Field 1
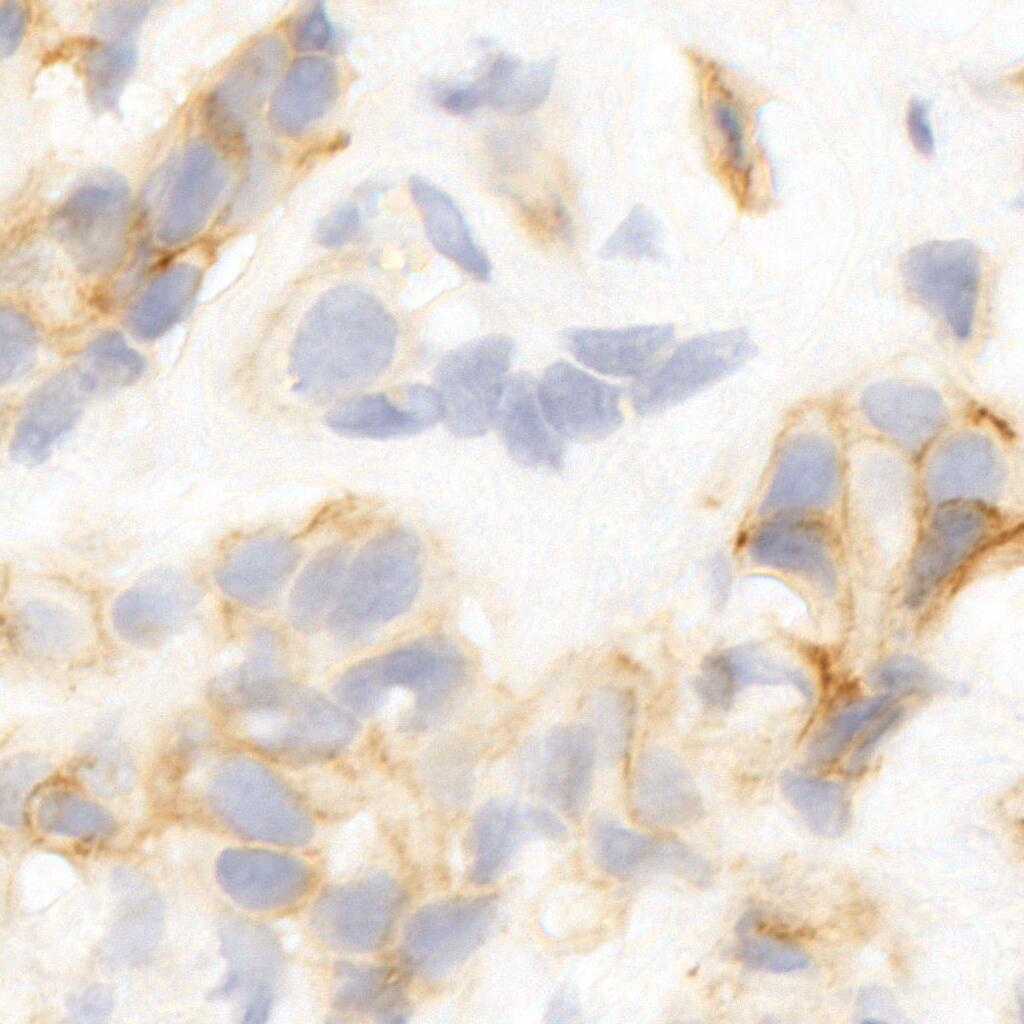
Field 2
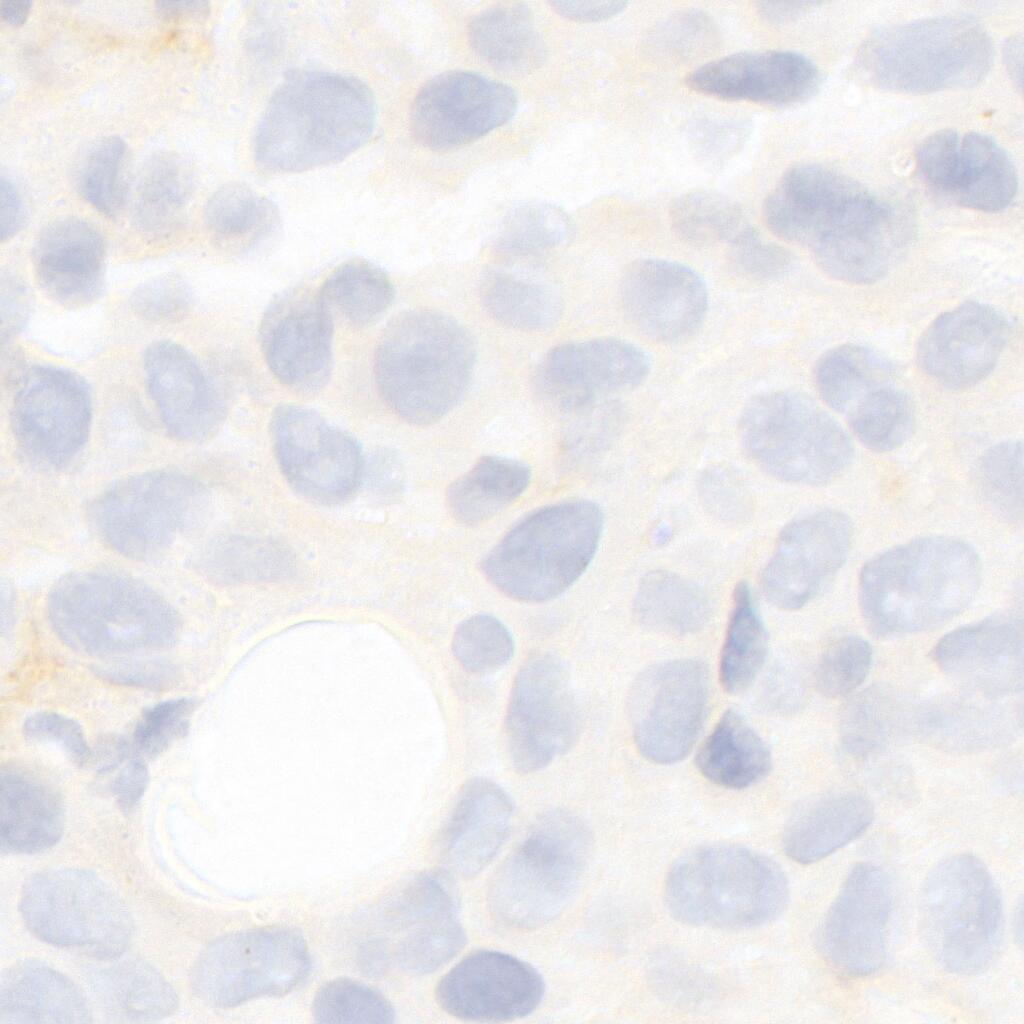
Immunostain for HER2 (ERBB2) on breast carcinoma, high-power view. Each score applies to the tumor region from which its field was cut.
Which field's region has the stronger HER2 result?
The region of Field 1 (1+) scores higher than the region of Field 2 (0).
Field 1: negative.
Field 2: negative.